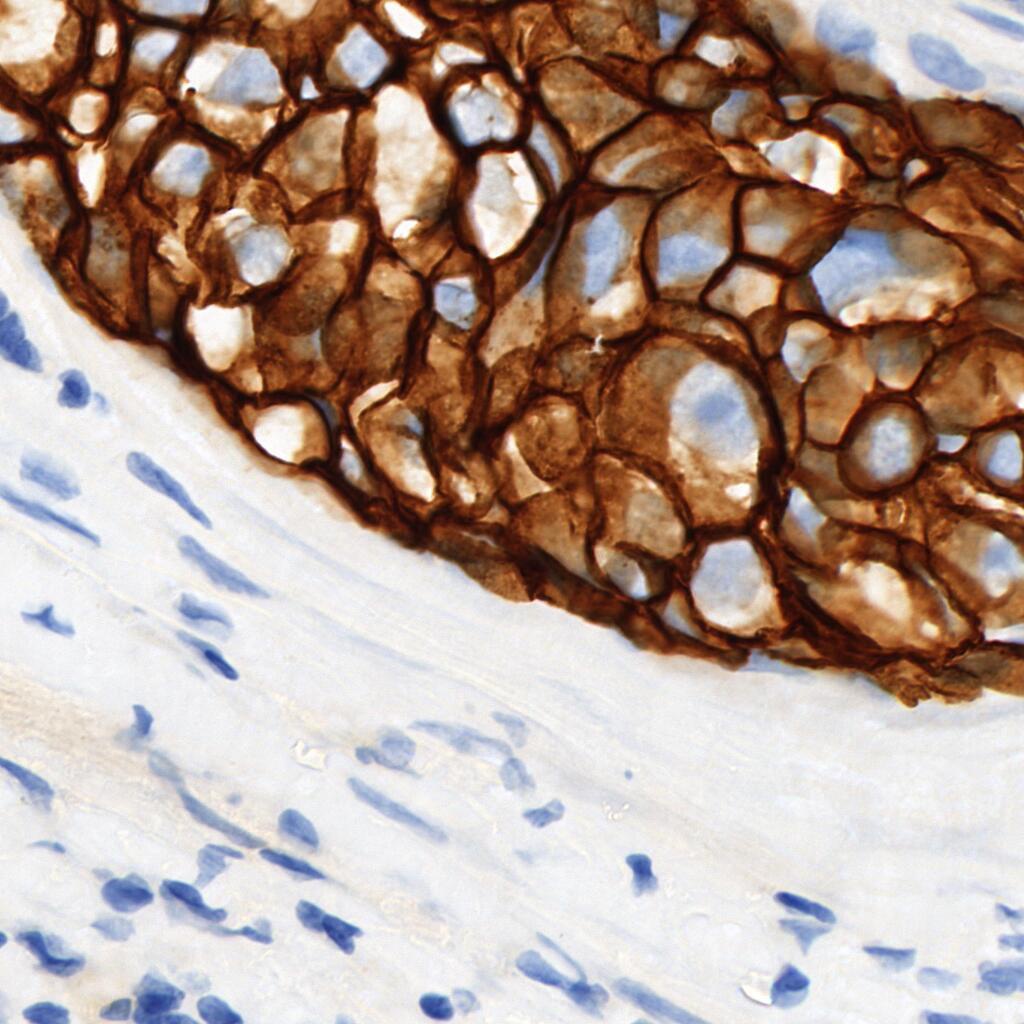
HER2 IHC of a breast tumor.
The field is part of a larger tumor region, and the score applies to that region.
IHC score of the tumor region: 3+ (positive).